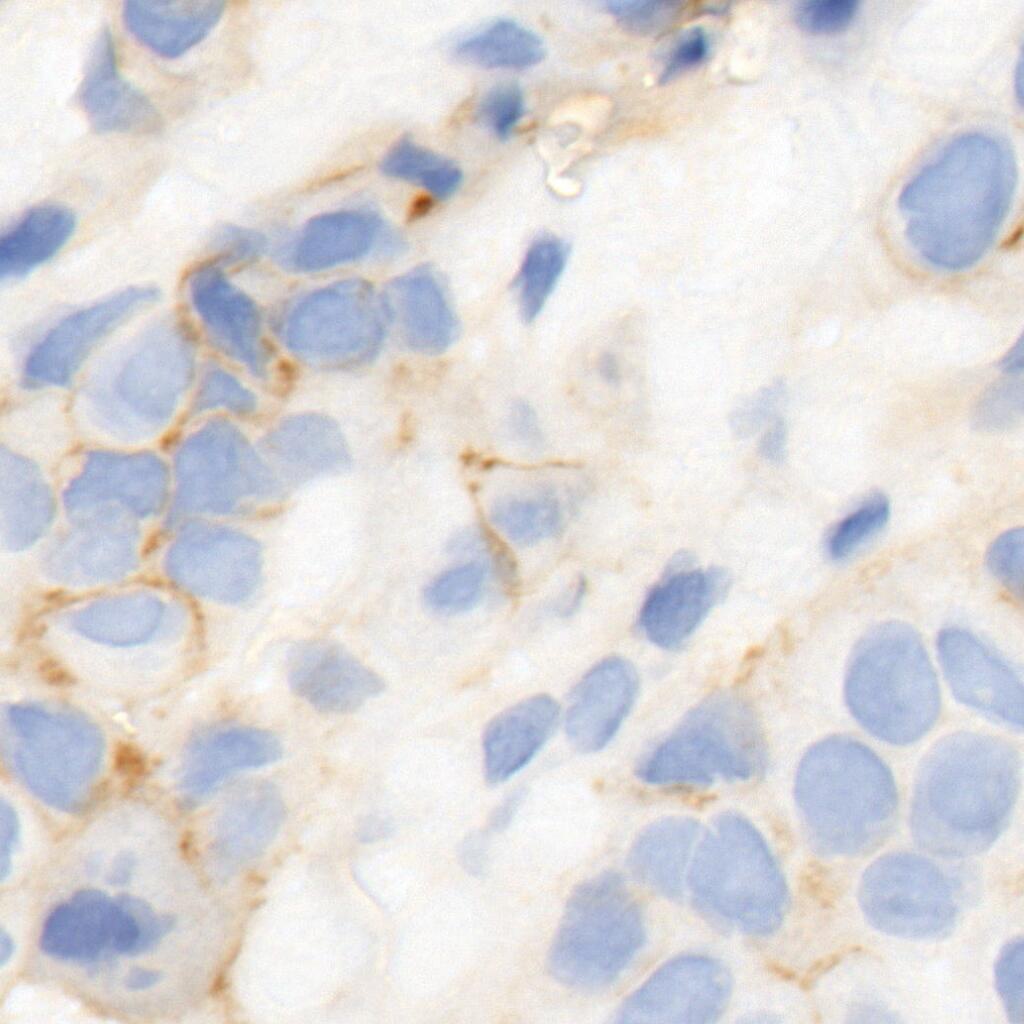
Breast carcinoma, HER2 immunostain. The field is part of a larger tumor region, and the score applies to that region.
Region's HER2 IHC score: 1+
Interpretation: negative